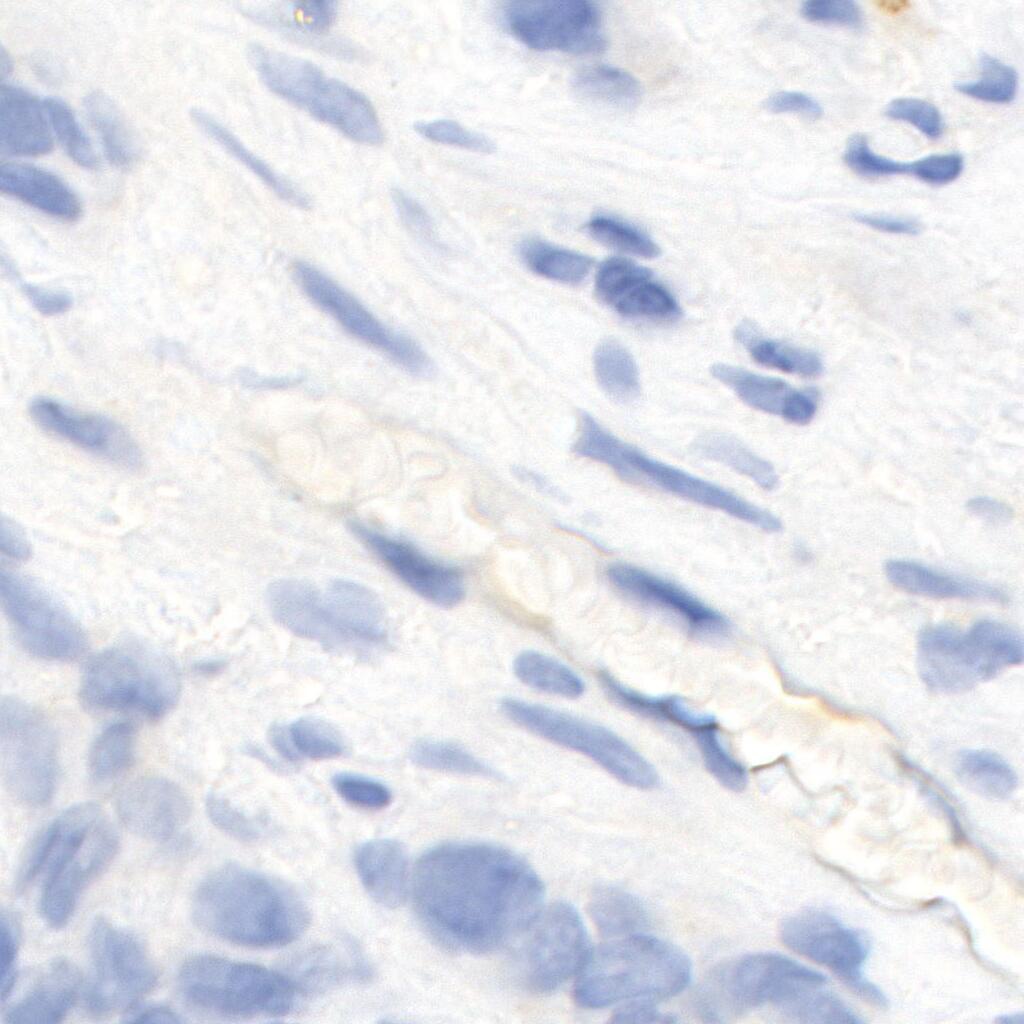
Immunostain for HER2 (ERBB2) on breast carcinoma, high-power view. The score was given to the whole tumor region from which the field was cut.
HER2 score of the region: 0 (negative).